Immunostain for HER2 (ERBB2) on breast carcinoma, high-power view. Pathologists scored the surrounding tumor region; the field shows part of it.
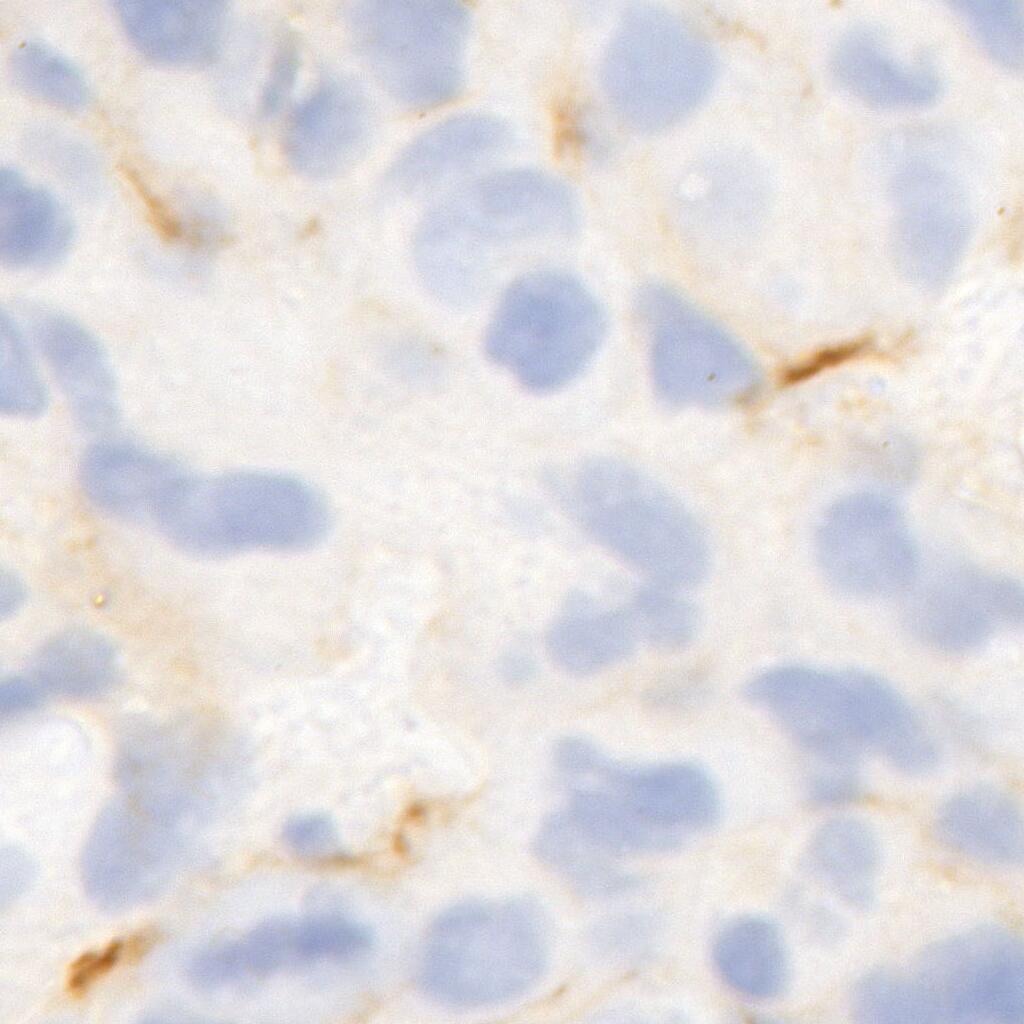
Region's HER2 IHC score: 1+
Interpretation: negative